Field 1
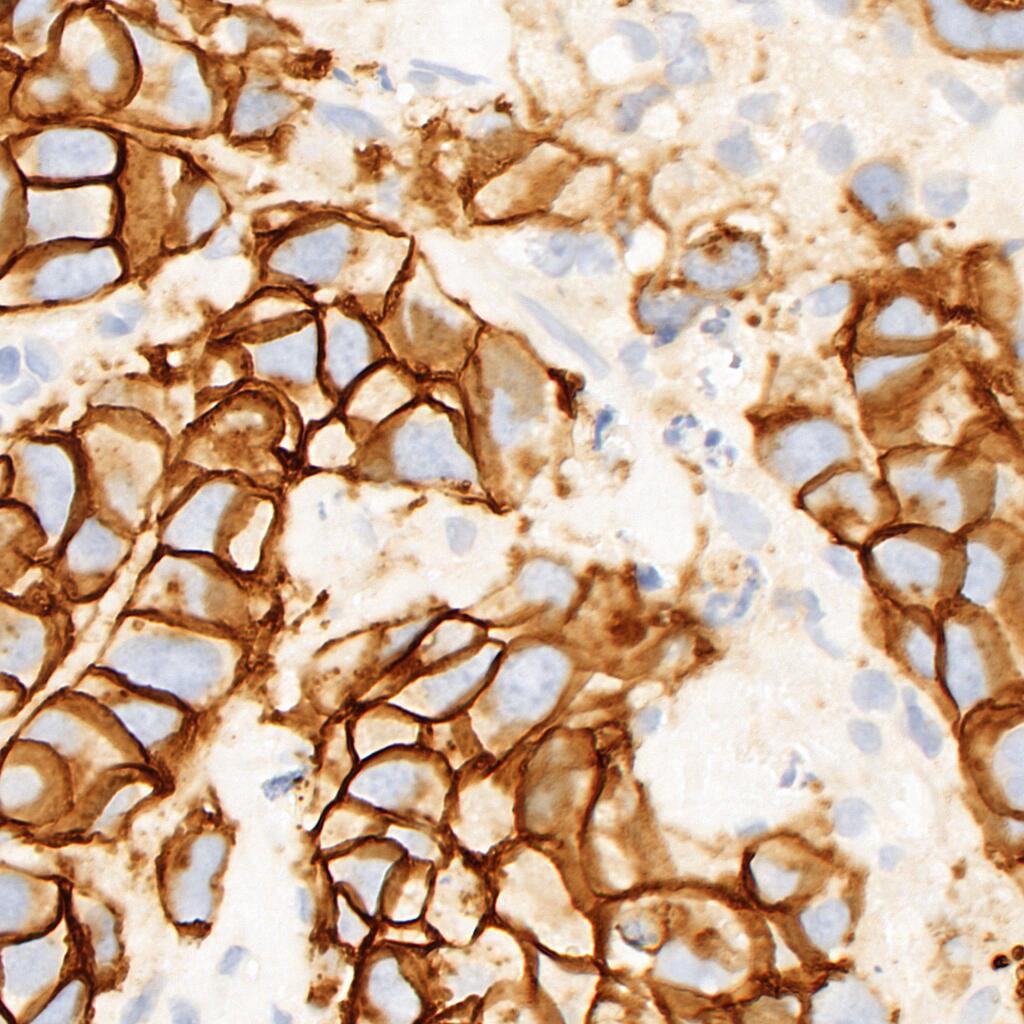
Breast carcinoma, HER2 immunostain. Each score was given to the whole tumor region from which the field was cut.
The region is positive for HER2 by immunohistochemistry (score 3+).
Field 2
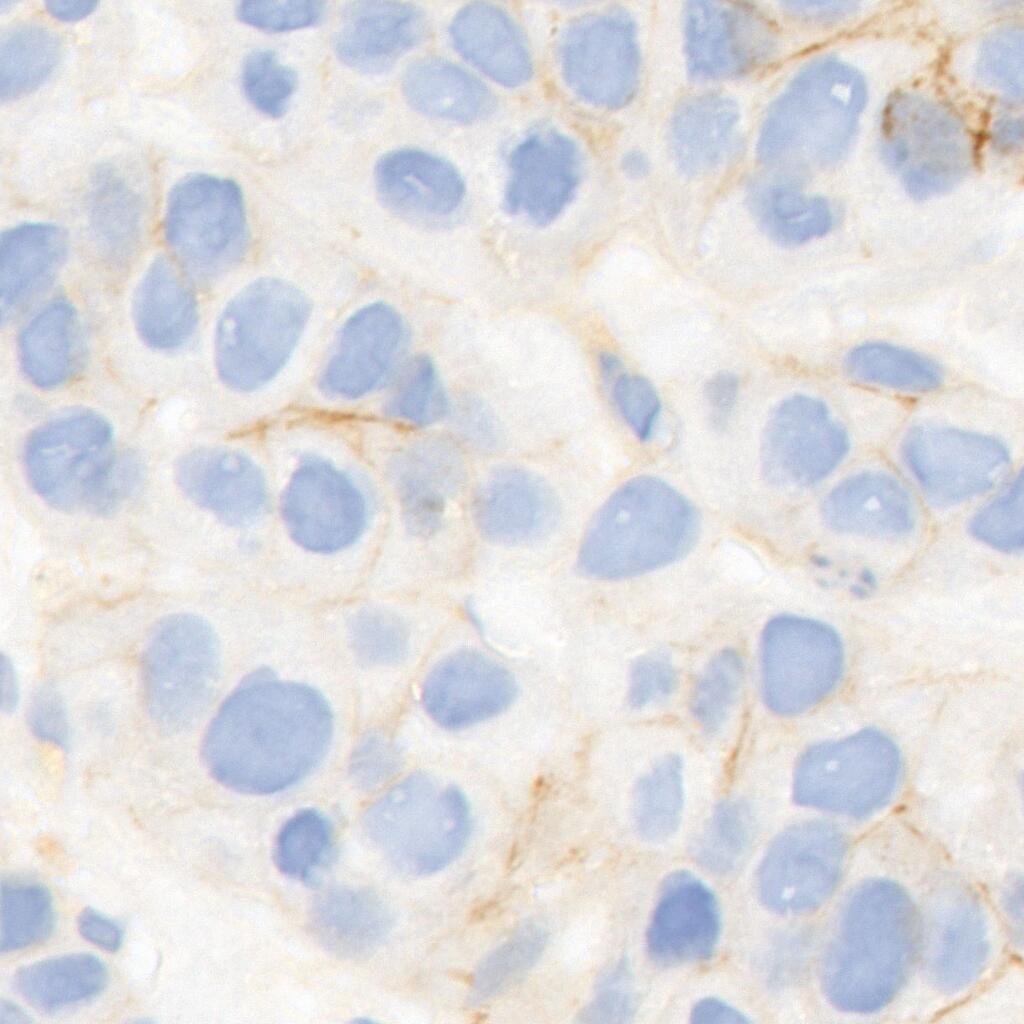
IHC score of the tumor region: 1+, negative. This score means faint or weak, incomplete membrane staining.